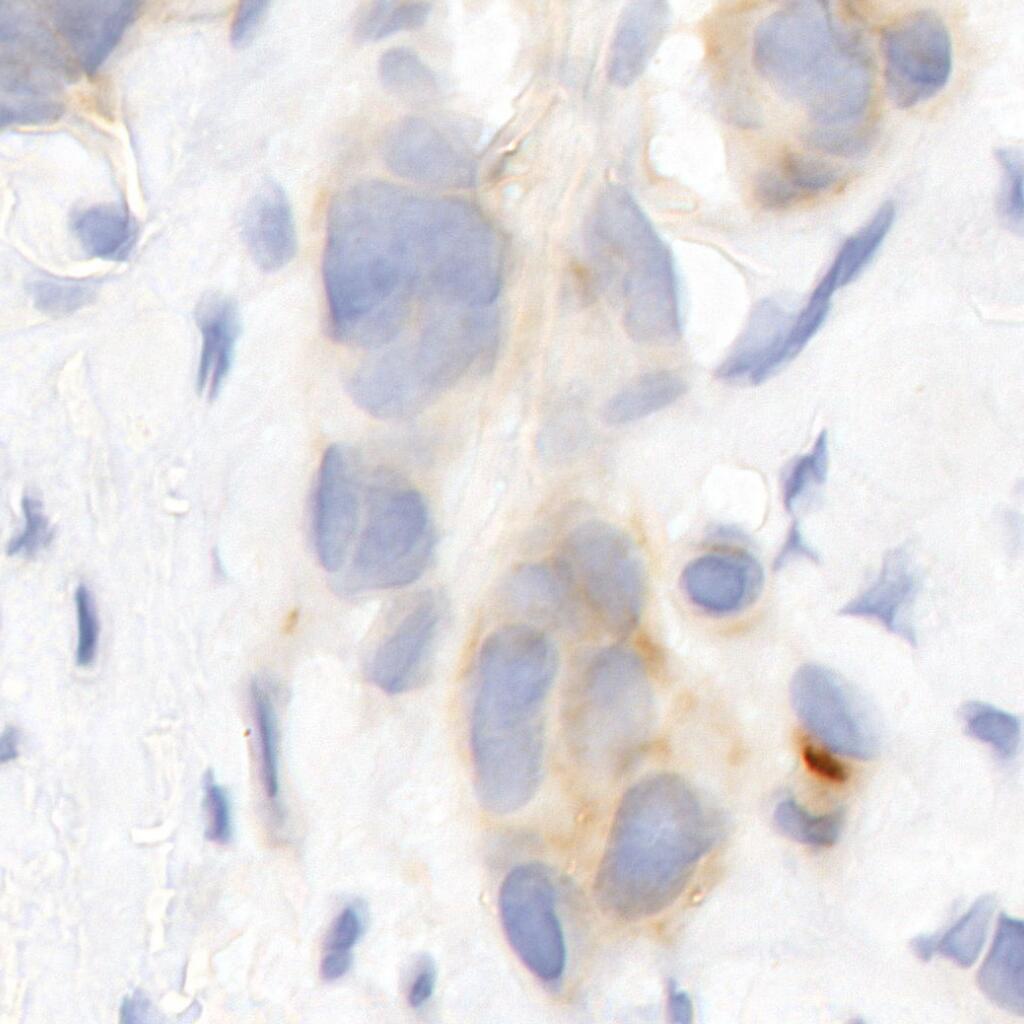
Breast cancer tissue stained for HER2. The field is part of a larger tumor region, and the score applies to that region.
{"region_her2_score": "1+", "interpretation": "negative"}